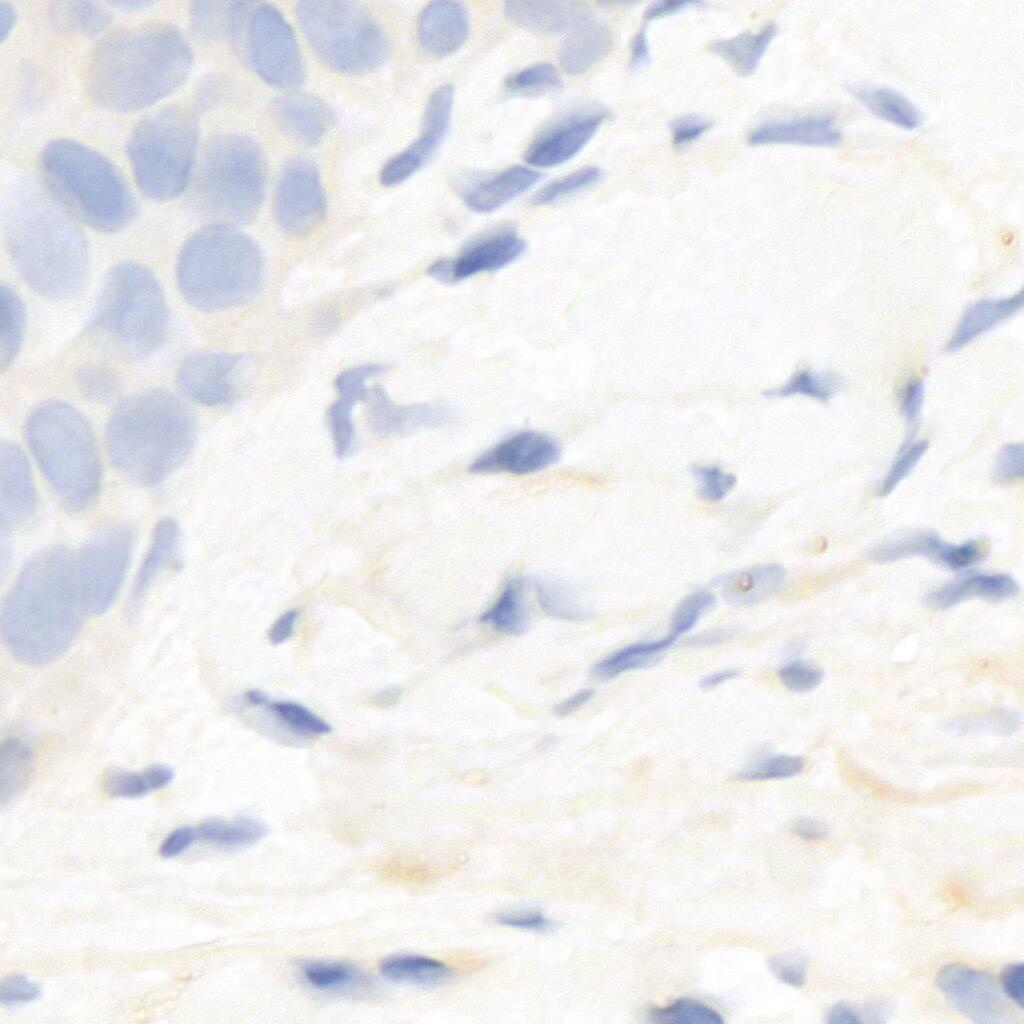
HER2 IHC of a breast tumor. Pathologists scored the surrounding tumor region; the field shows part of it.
Region's HER2 IHC score: 0
Interpretation: negative